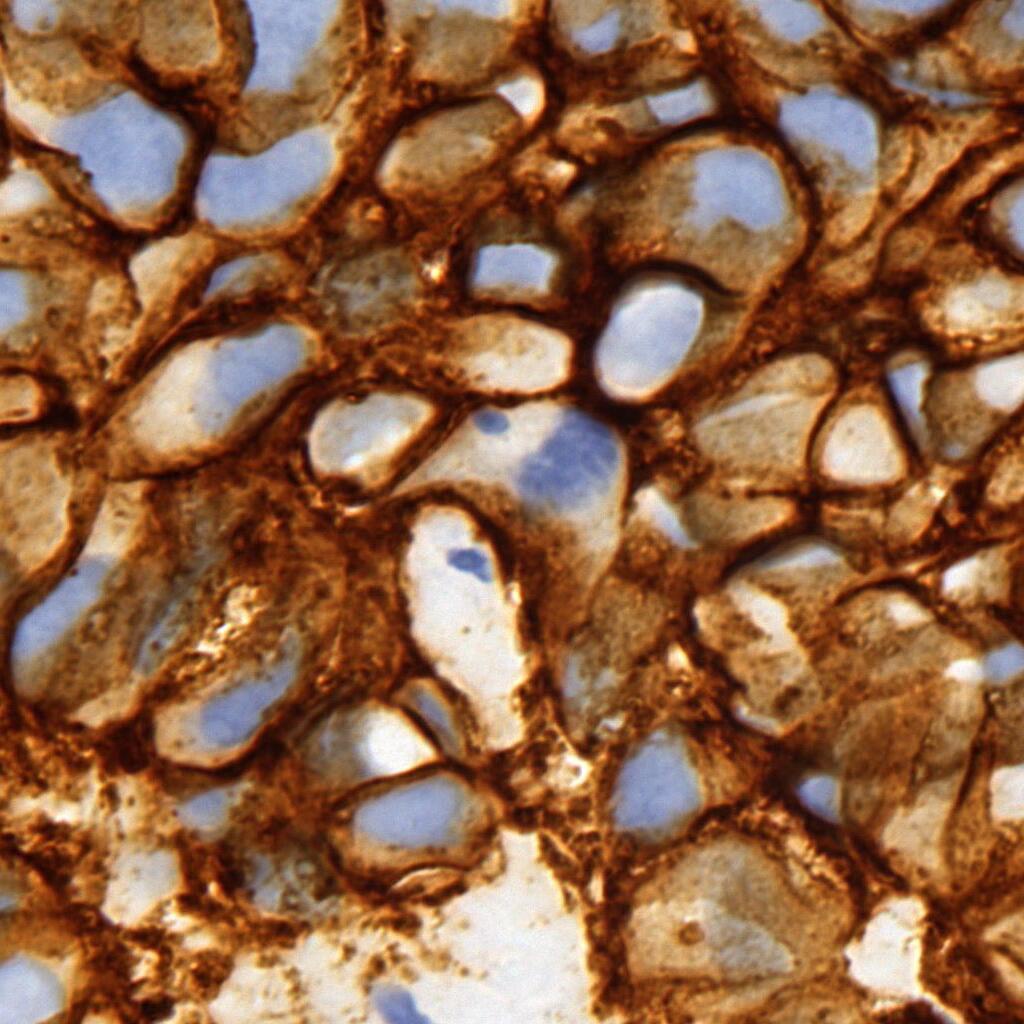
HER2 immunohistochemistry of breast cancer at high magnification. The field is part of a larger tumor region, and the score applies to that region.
Region's HER2 IHC score: 3+
Interpretation: positive